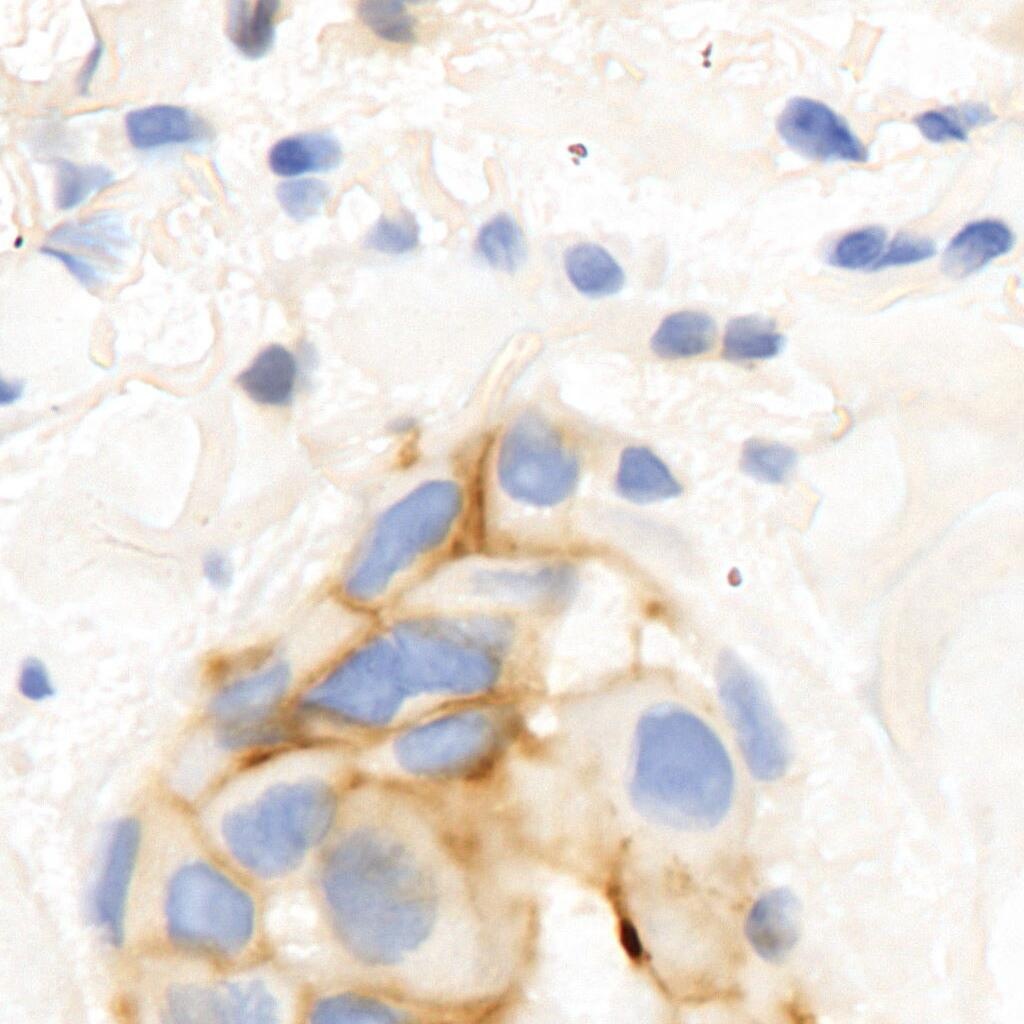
Breast cancer tissue stained for HER2.
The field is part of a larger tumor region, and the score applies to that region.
IHC score of the tumor region: 2+
Interpretation: equivocal